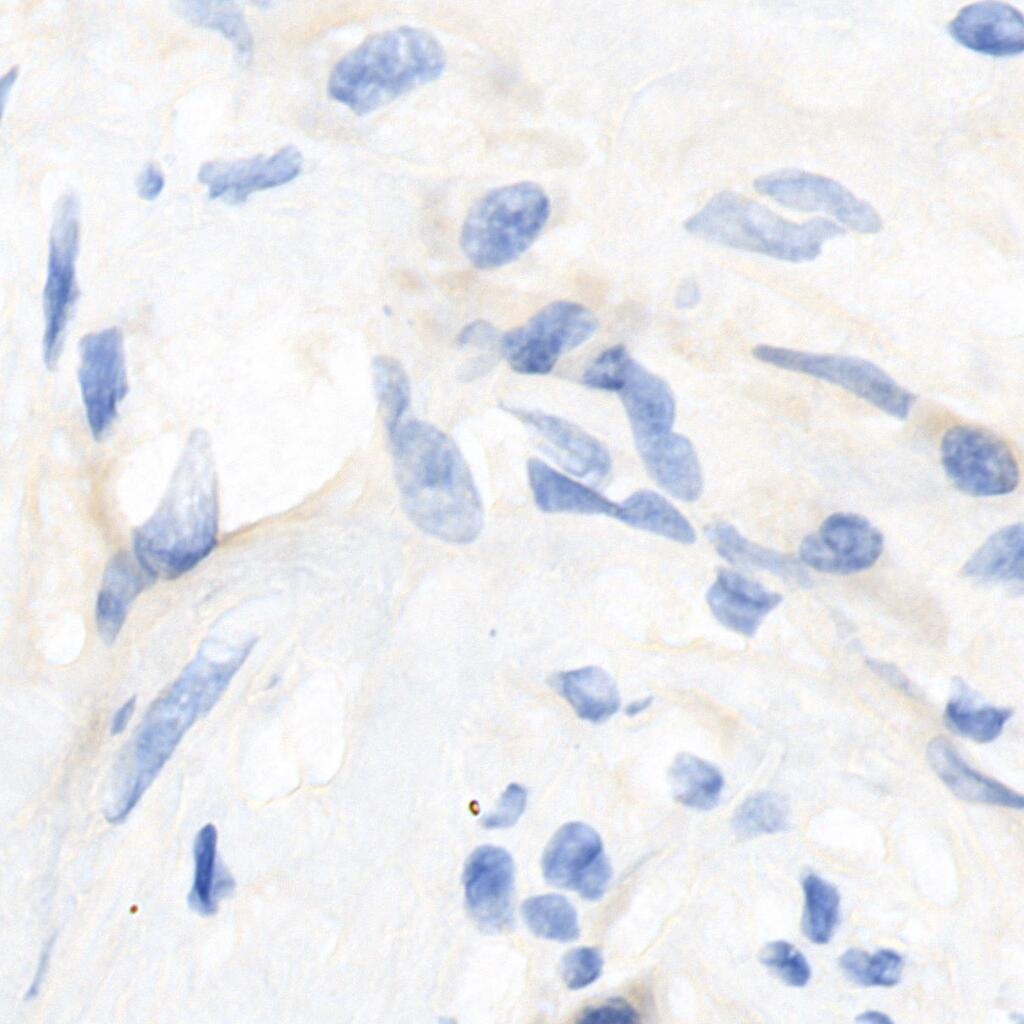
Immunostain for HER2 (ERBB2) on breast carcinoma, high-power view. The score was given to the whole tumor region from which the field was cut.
Region's HER2 IHC score: 0
Interpretation: negative